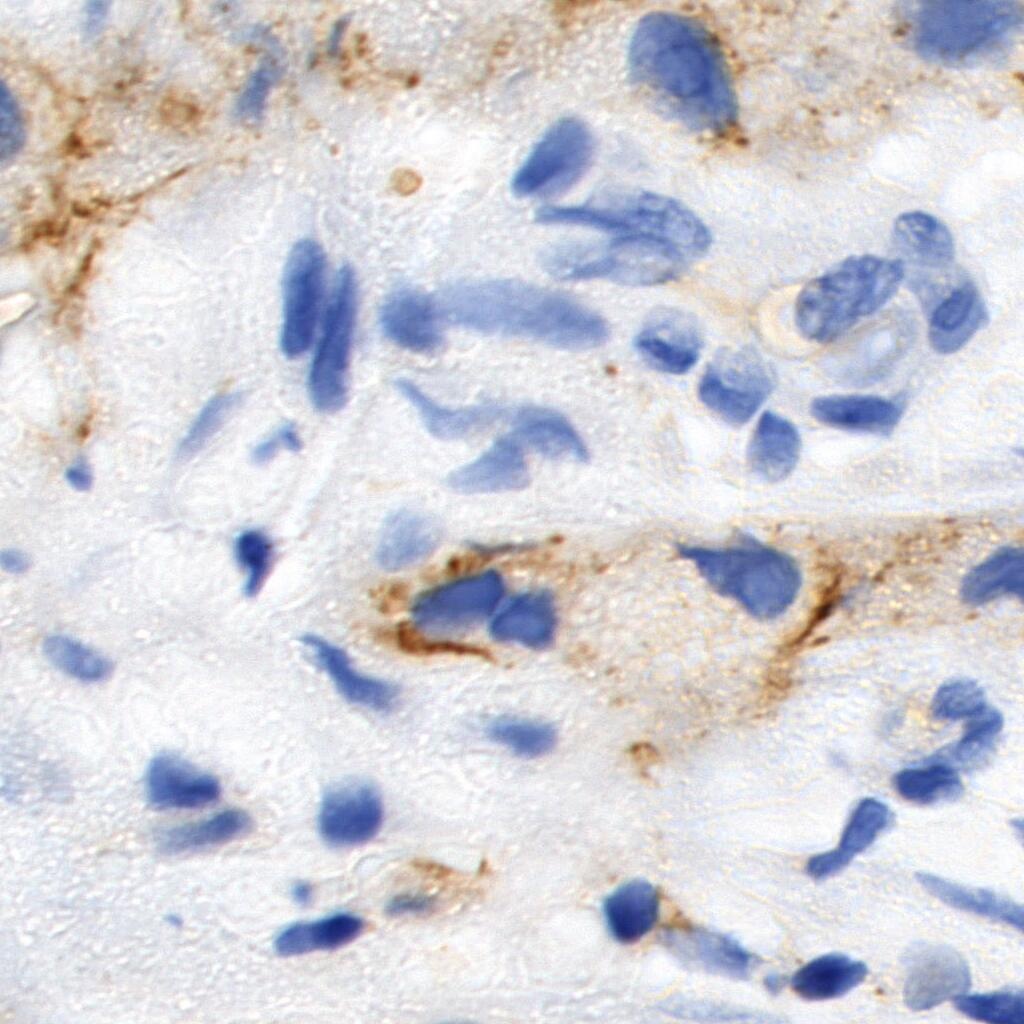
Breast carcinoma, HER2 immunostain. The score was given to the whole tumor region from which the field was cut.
Region's HER2 IHC score: 2+ (equivocal).